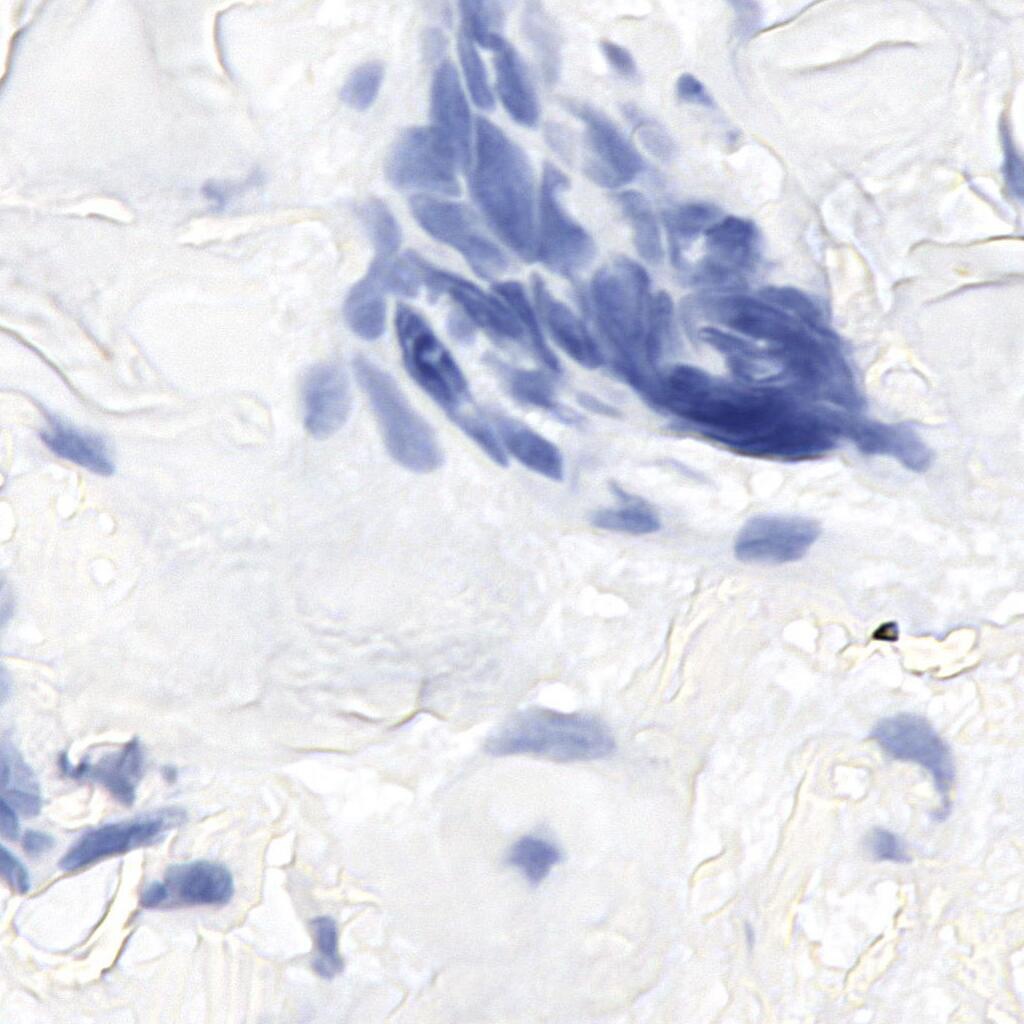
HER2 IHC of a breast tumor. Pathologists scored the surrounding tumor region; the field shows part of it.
{"region_her2_ihc_score": "0", "interpretation": "negative"}